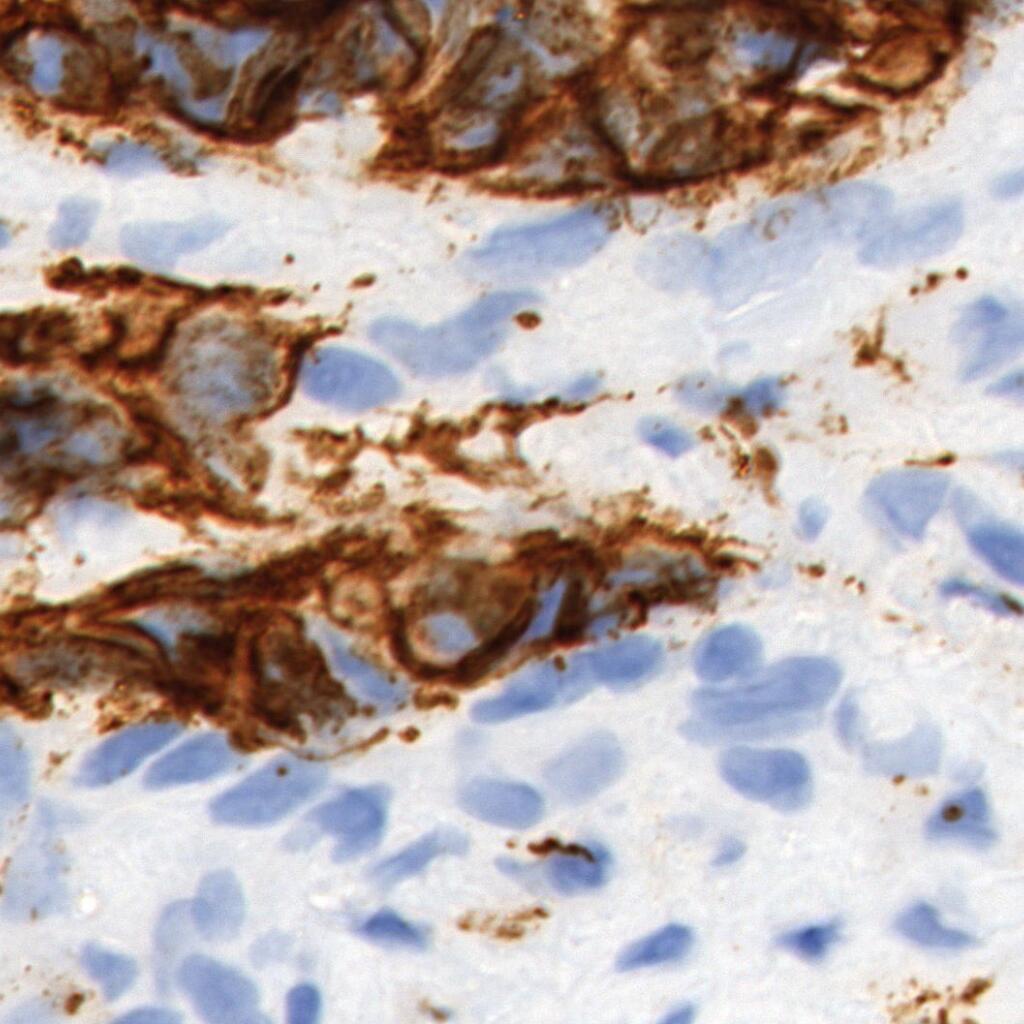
Breast carcinoma, HER2 immunostain.
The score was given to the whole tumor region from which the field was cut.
HER2 score of the region: 3+
Interpretation: positive